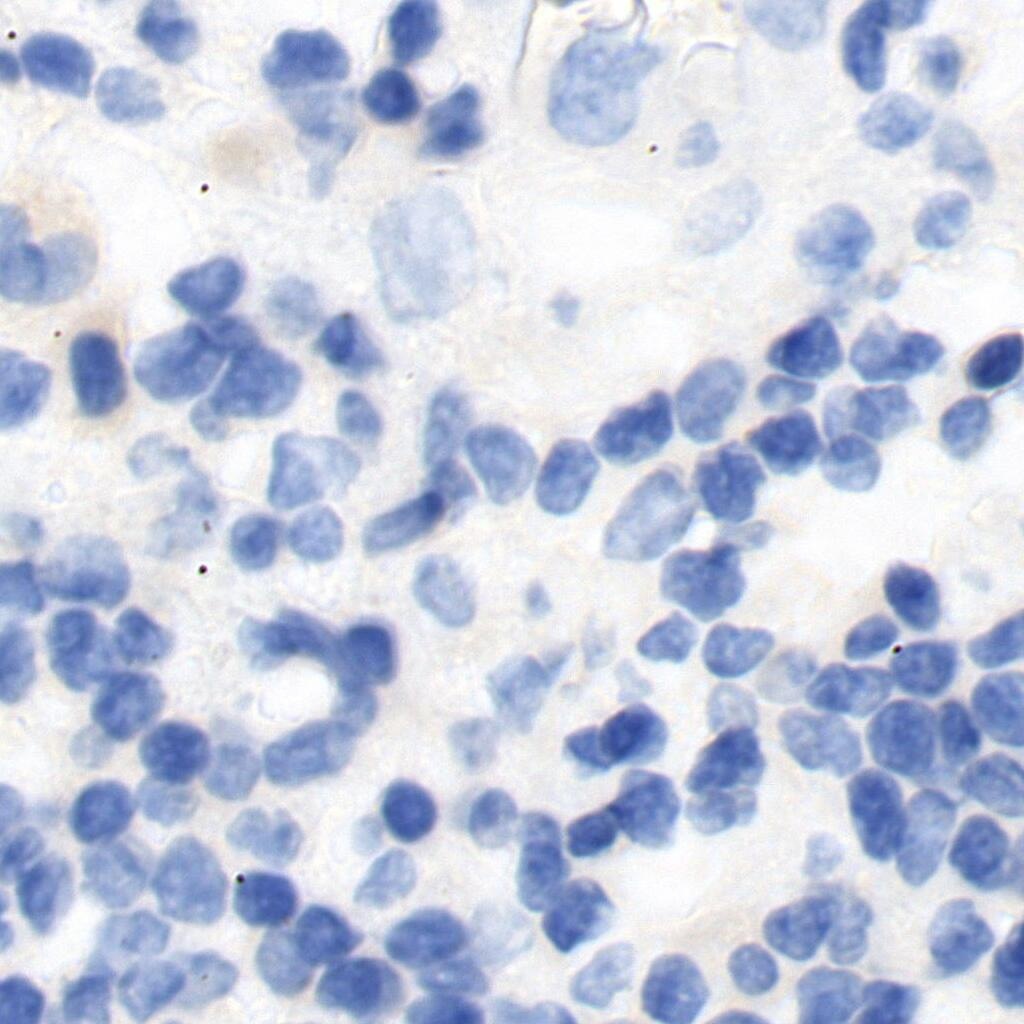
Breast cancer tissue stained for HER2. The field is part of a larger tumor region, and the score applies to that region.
The region is negative for HER2 by immunohistochemistry (score 0). A patient's HER2 score is read over the whole tumor, not one field.